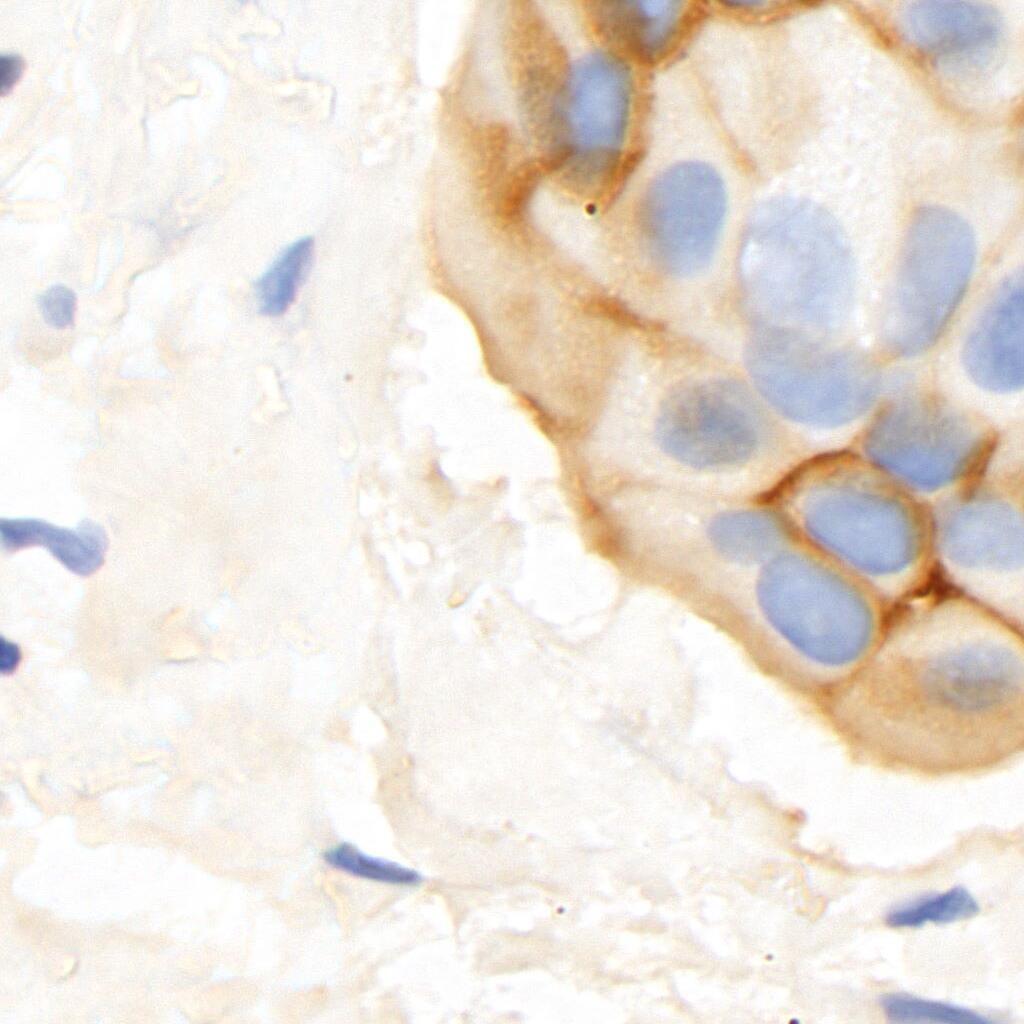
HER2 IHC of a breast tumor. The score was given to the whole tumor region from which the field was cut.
{"region_her2_ihc_score": "2+", "interpretation": "equivocal"}